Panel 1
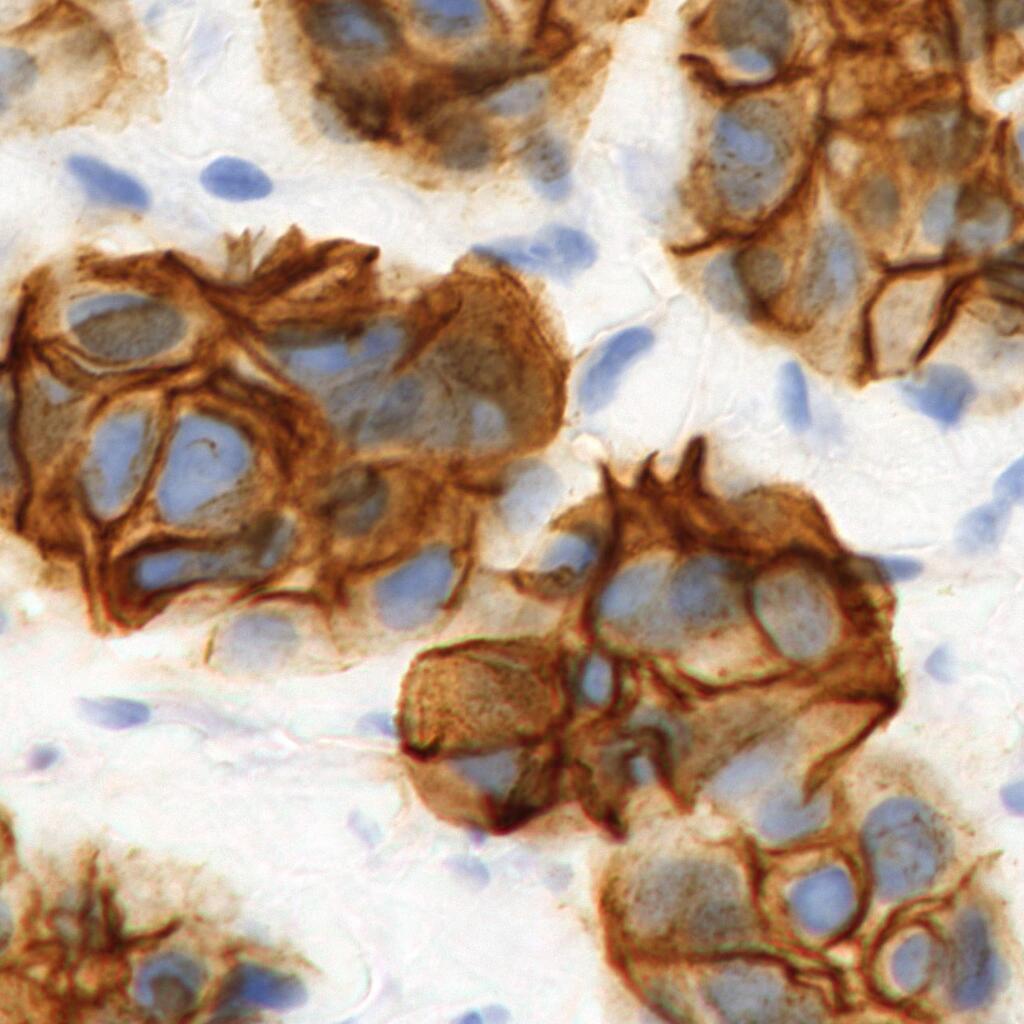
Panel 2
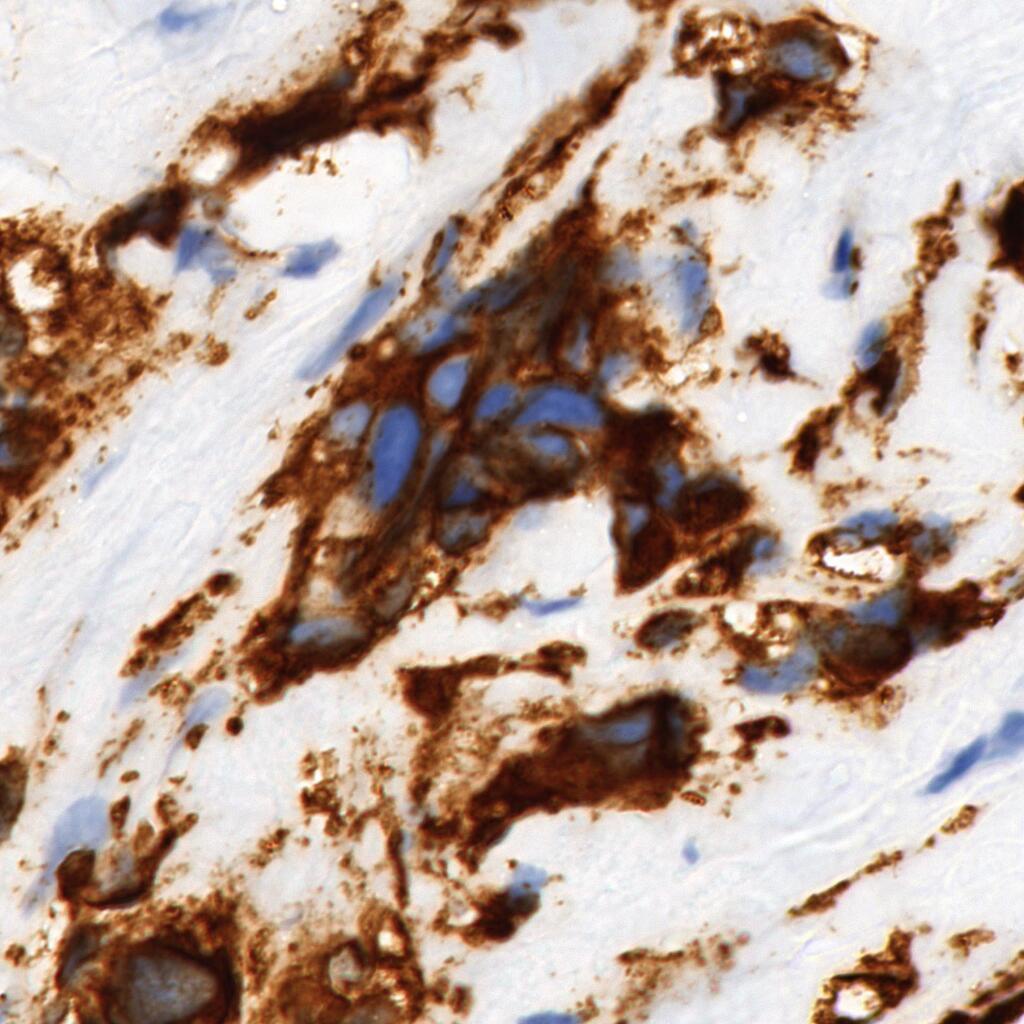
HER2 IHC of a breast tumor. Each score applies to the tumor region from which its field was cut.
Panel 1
The region scores 3+, a score defined as intense, complete circumferential membrane staining in over 10% of tumor cells. The result is positive.
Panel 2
The region is positive for HER2 by immunohistochemistry (score 3+).